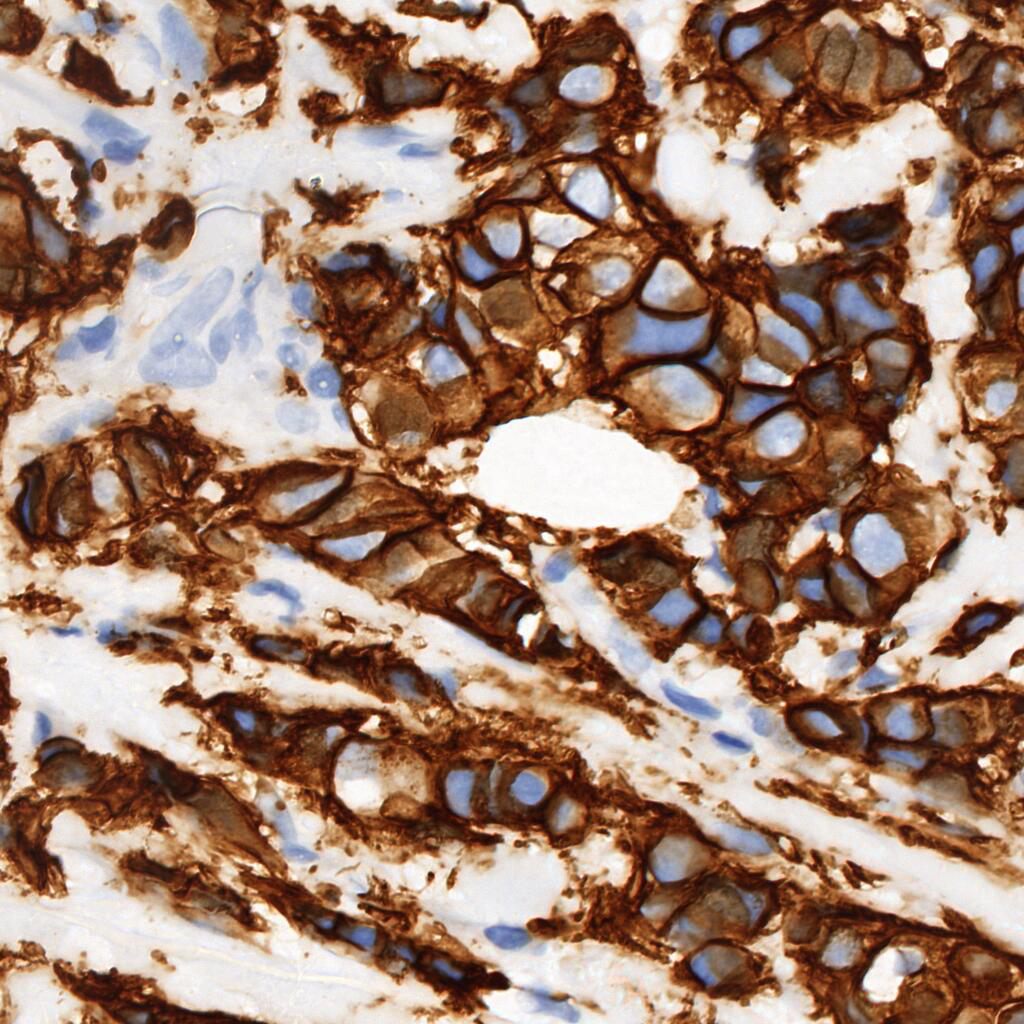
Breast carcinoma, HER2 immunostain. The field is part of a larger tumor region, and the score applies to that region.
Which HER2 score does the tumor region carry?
Region's HER2 IHC score: 3+ (positive).